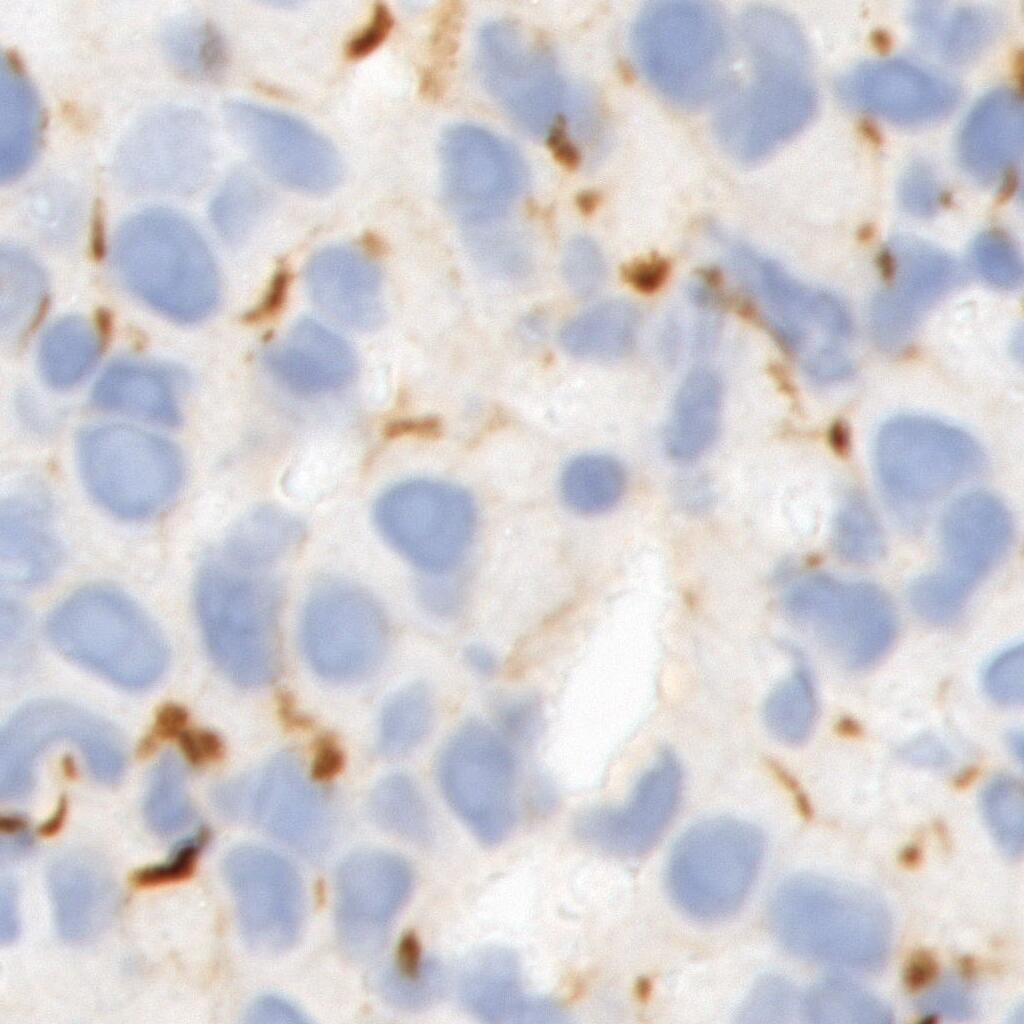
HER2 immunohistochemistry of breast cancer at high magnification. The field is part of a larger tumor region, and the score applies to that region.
Region's HER2 IHC score: 1+, negative. This score means faint or weak, incomplete membrane staining.